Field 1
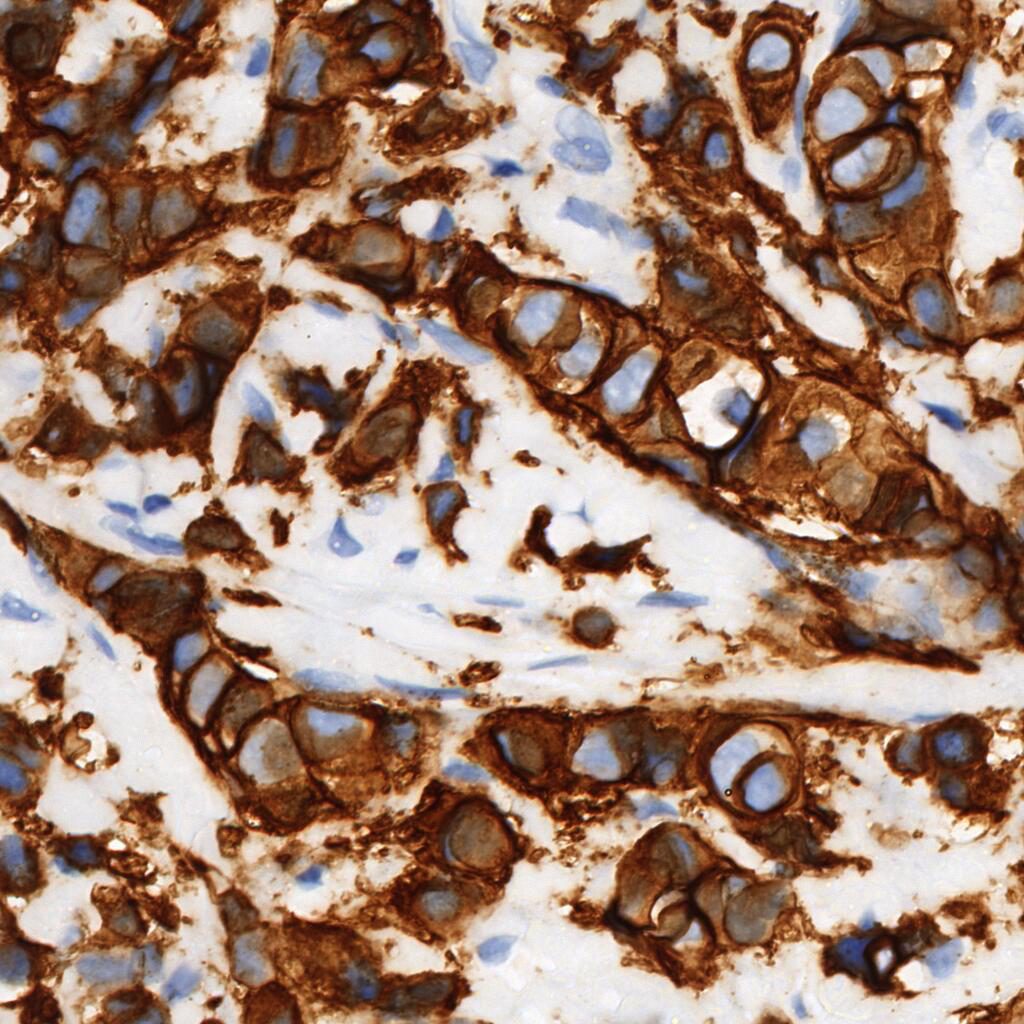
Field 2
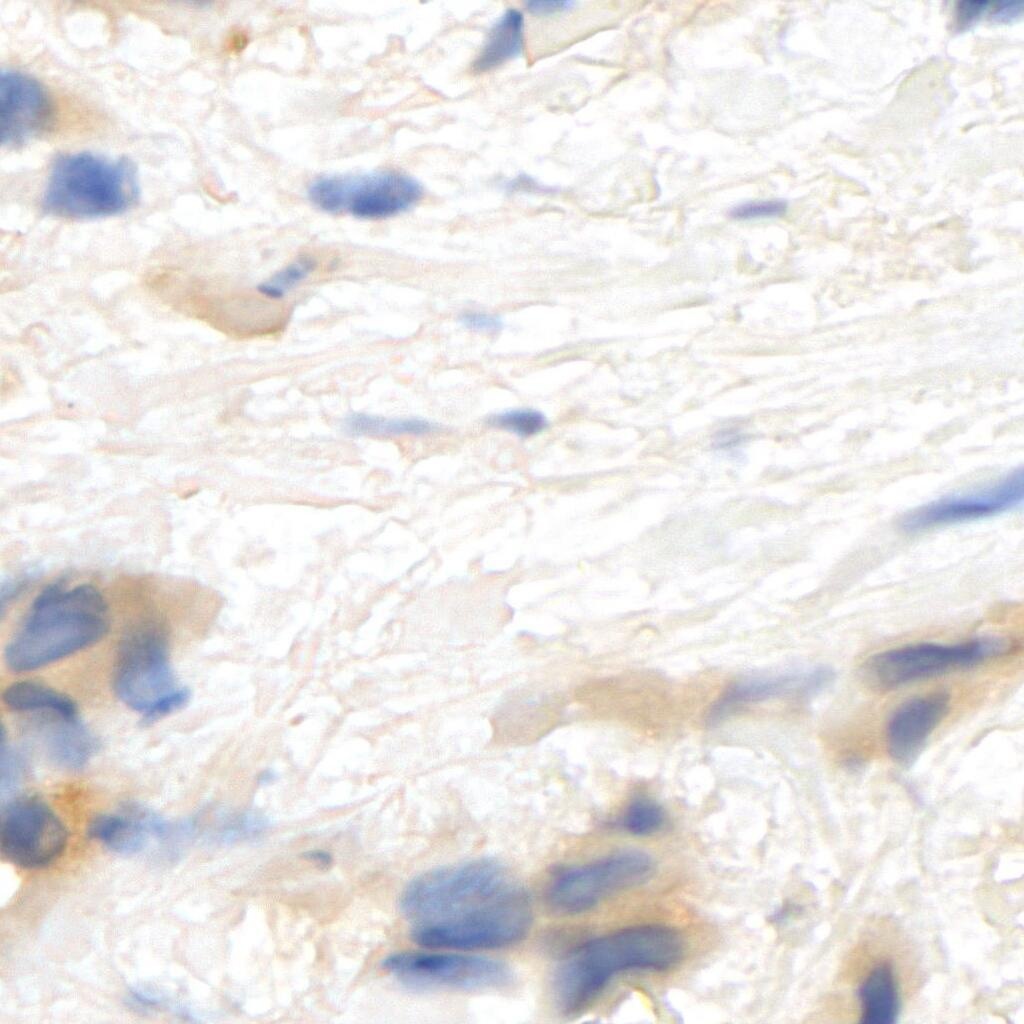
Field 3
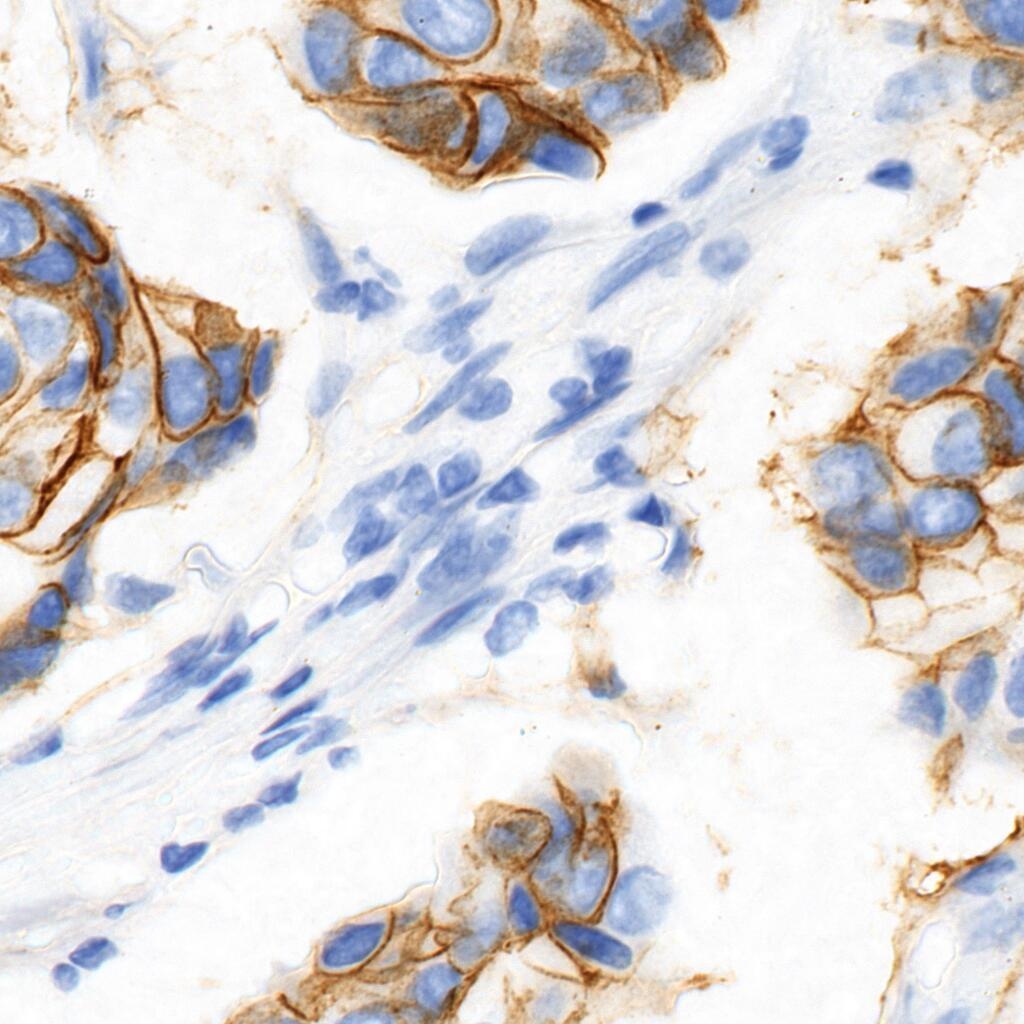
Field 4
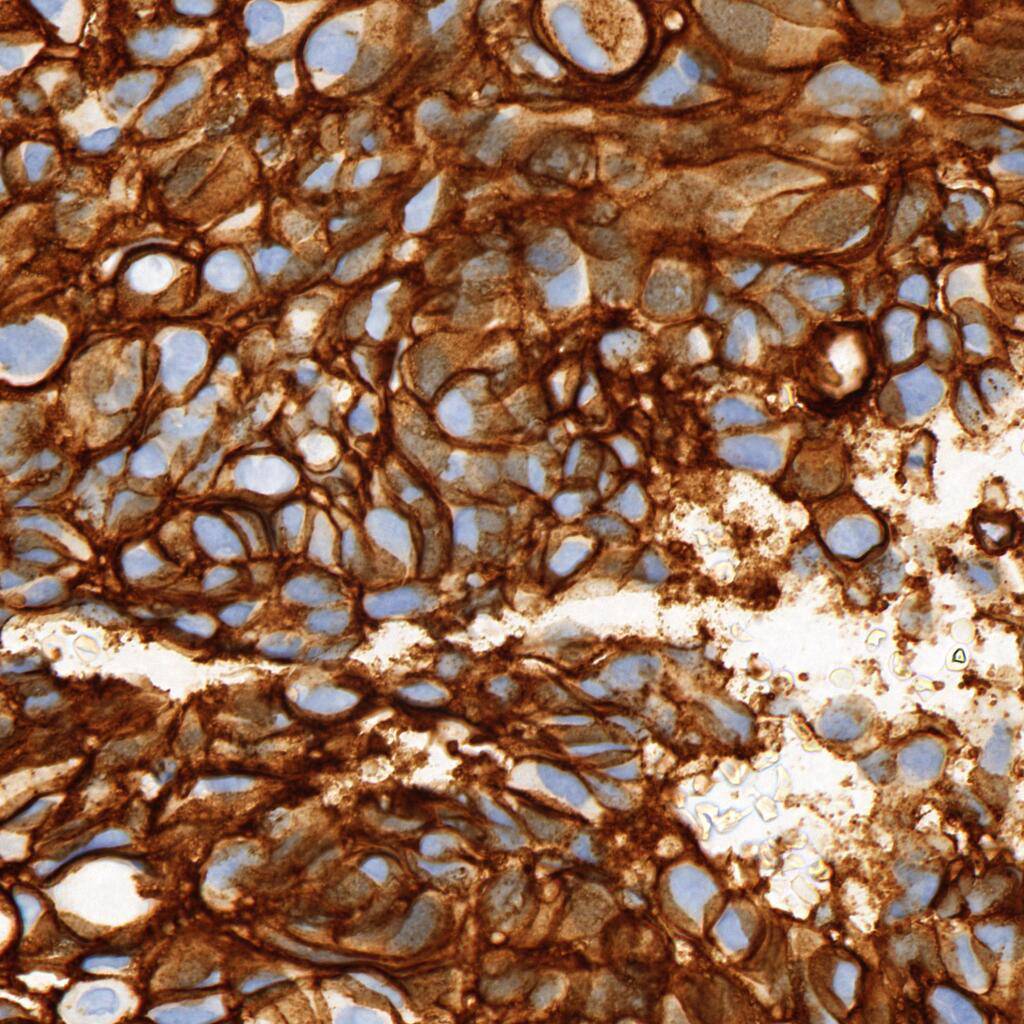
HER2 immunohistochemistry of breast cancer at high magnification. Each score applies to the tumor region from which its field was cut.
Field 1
Region's HER2 IHC score: 3+, positive. This score means intense, complete circumferential membrane staining in over 10% of tumor cells.
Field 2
The region scores 0, which is negative.
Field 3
IHC score of the tumor region: 2+, equivocal. This score means weak to moderate circumferential membrane staining in over 10% of tumor cells.
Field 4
The region scores 3+, which is positive.